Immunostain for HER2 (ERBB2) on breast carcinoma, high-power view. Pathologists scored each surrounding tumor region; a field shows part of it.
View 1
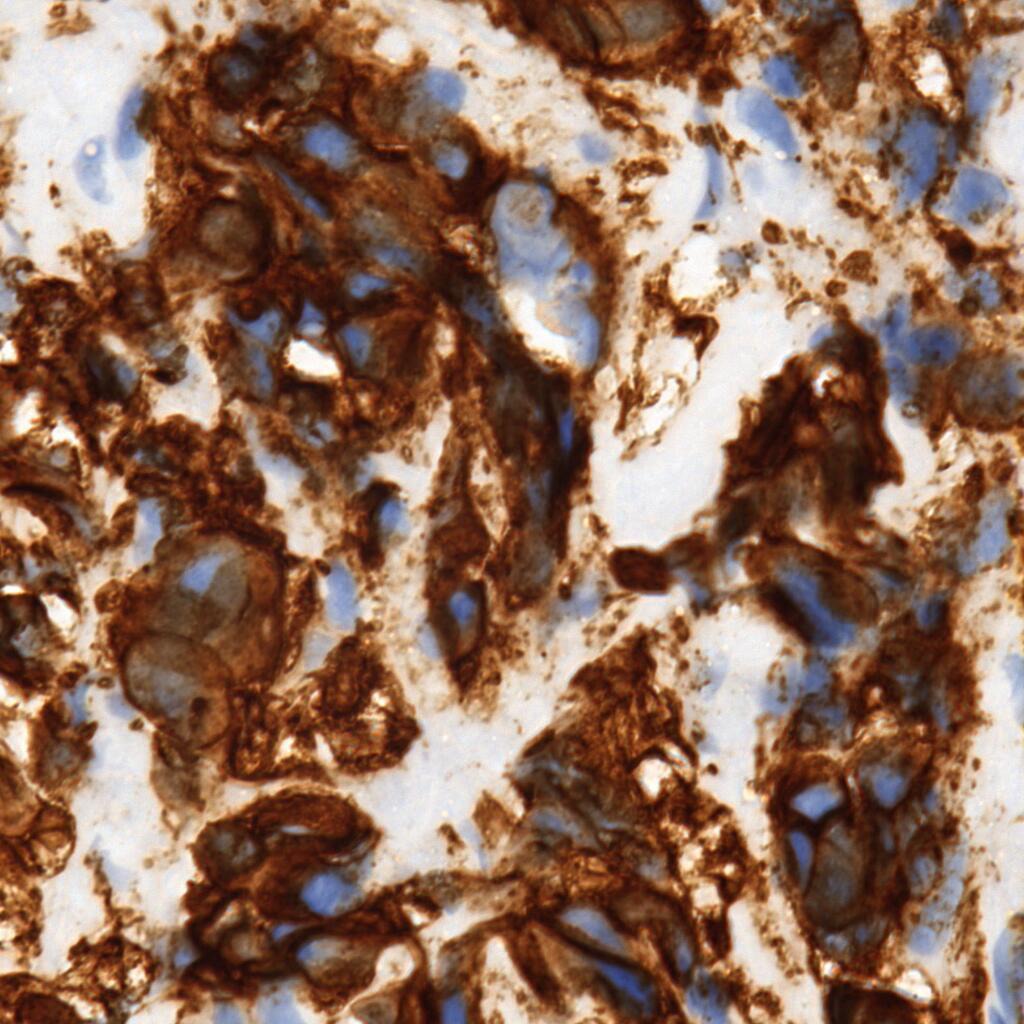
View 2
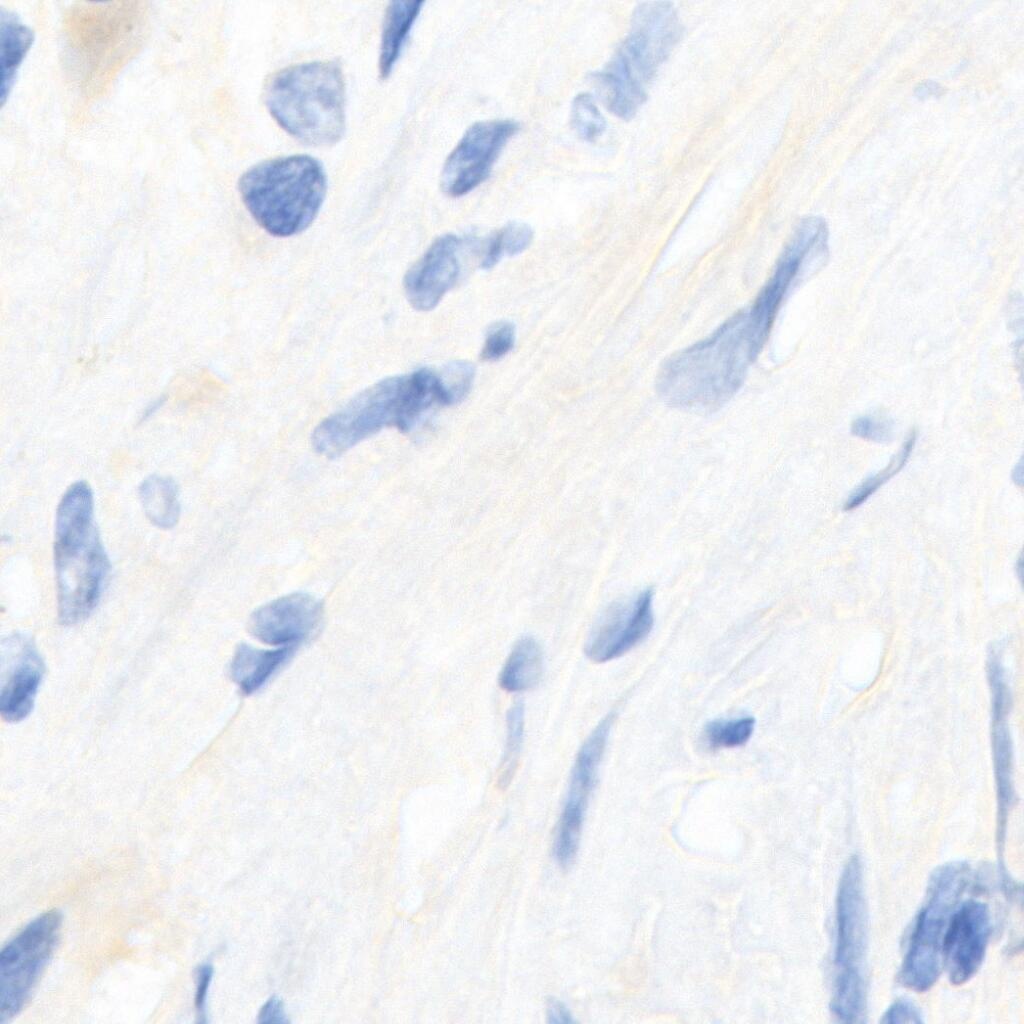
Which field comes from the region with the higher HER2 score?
The region of View 1 (3+) scores higher than the region of View 2 (0).
View 1: positive.
View 2: negative.